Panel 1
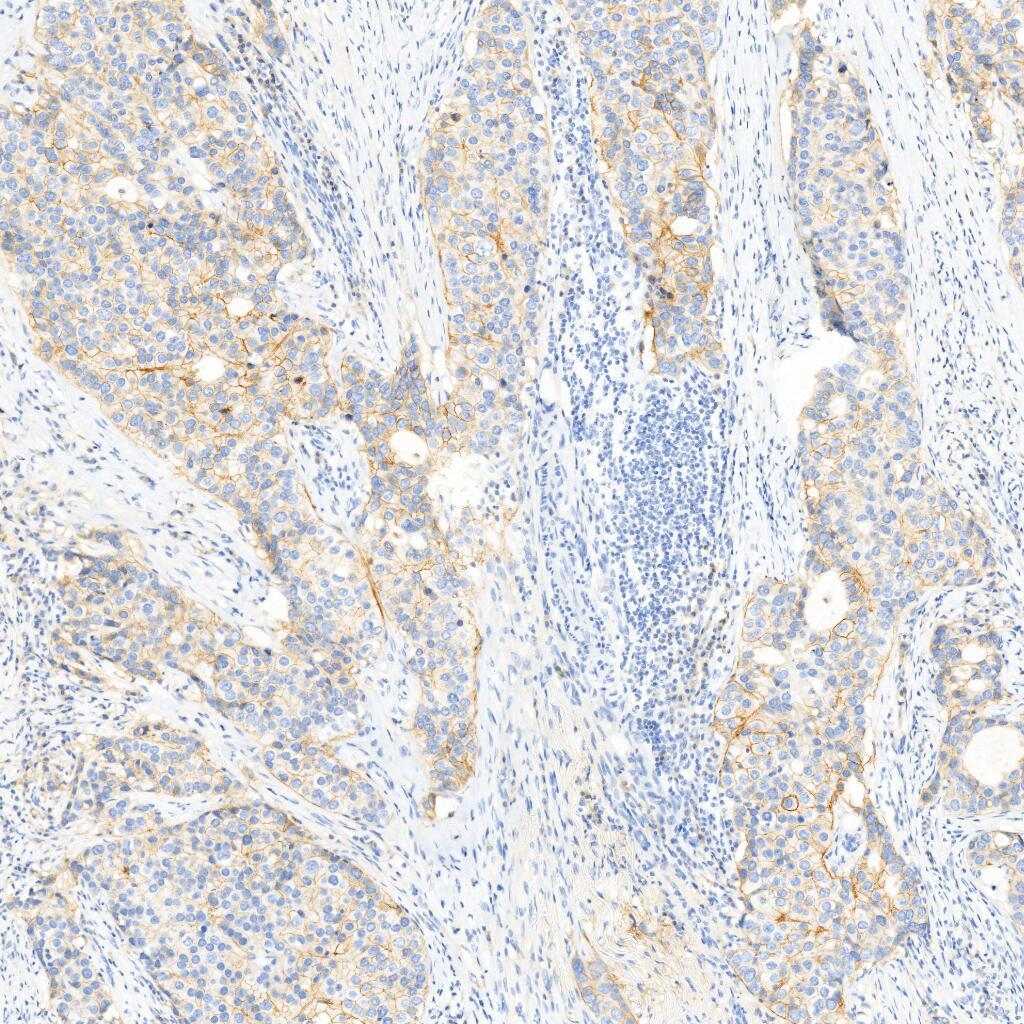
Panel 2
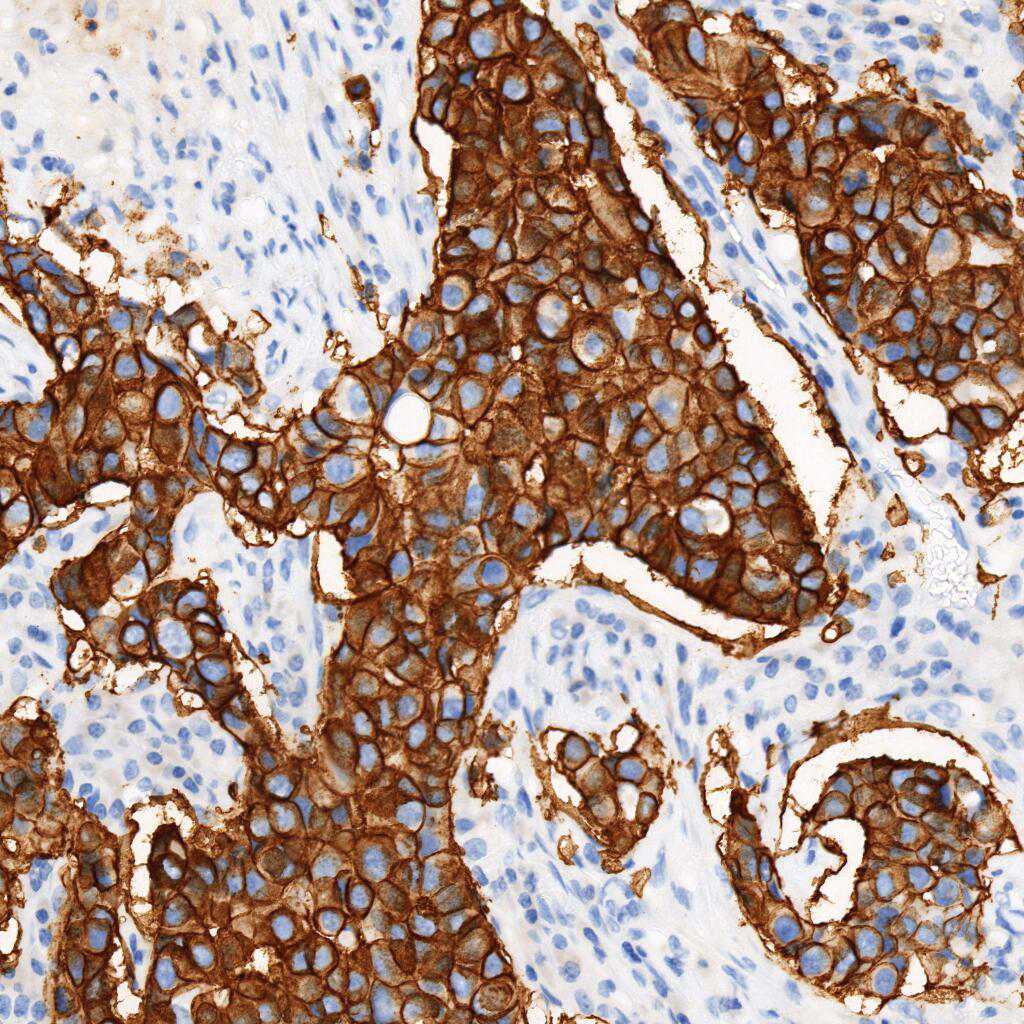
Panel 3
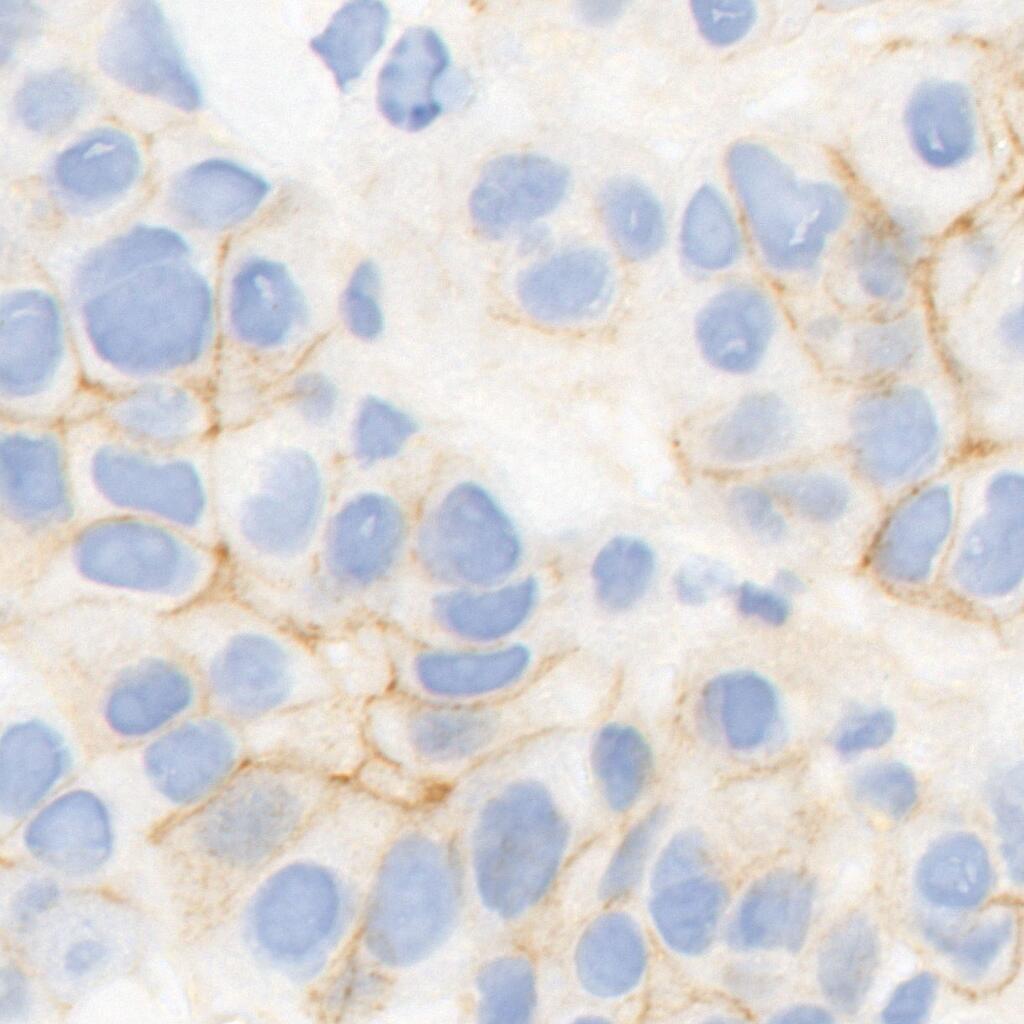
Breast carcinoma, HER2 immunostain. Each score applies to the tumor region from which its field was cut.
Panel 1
The region is equivocal for HER2 by immunohistochemistry (score 2+).
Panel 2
The region scores 3+, which is positive.
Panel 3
HER2 score of the region: 1+ (negative).